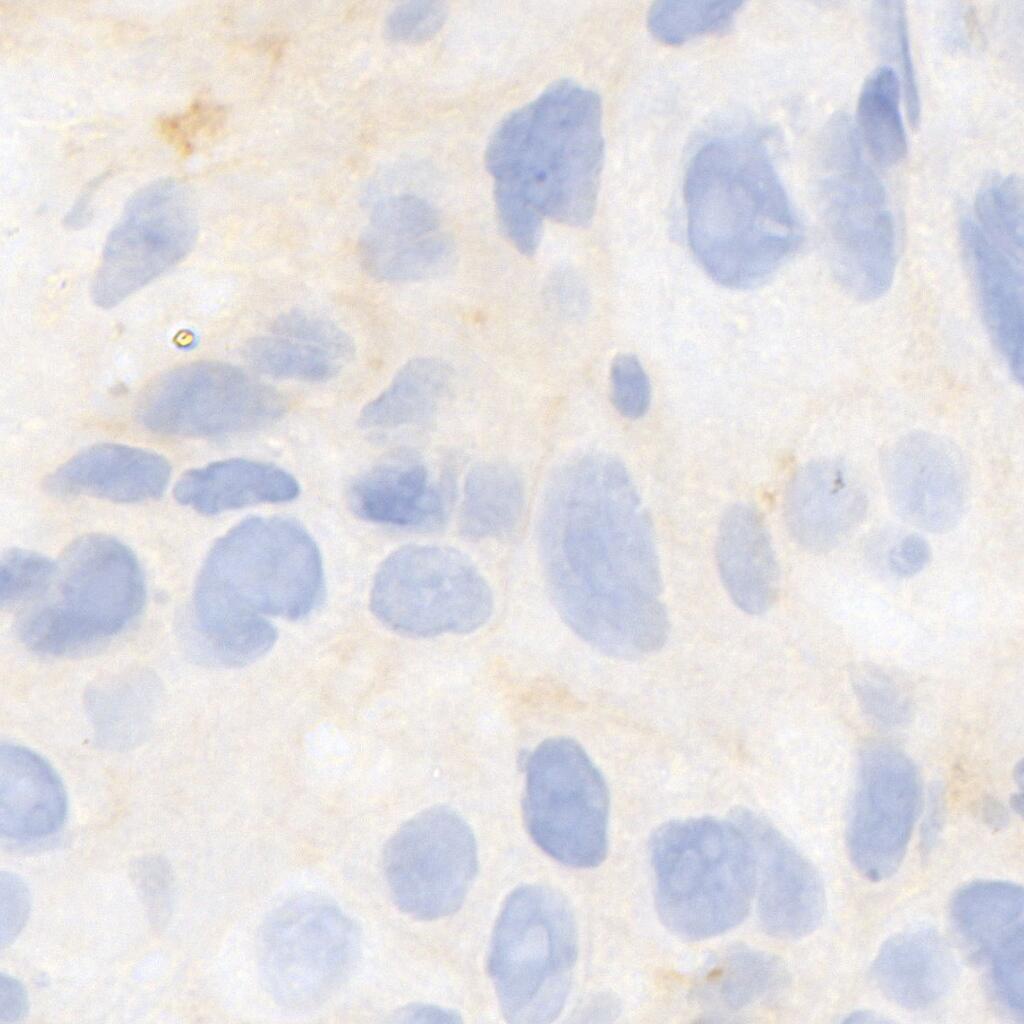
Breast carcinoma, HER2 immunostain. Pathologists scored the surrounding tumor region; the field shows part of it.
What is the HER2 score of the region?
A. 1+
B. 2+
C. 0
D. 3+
C. 0